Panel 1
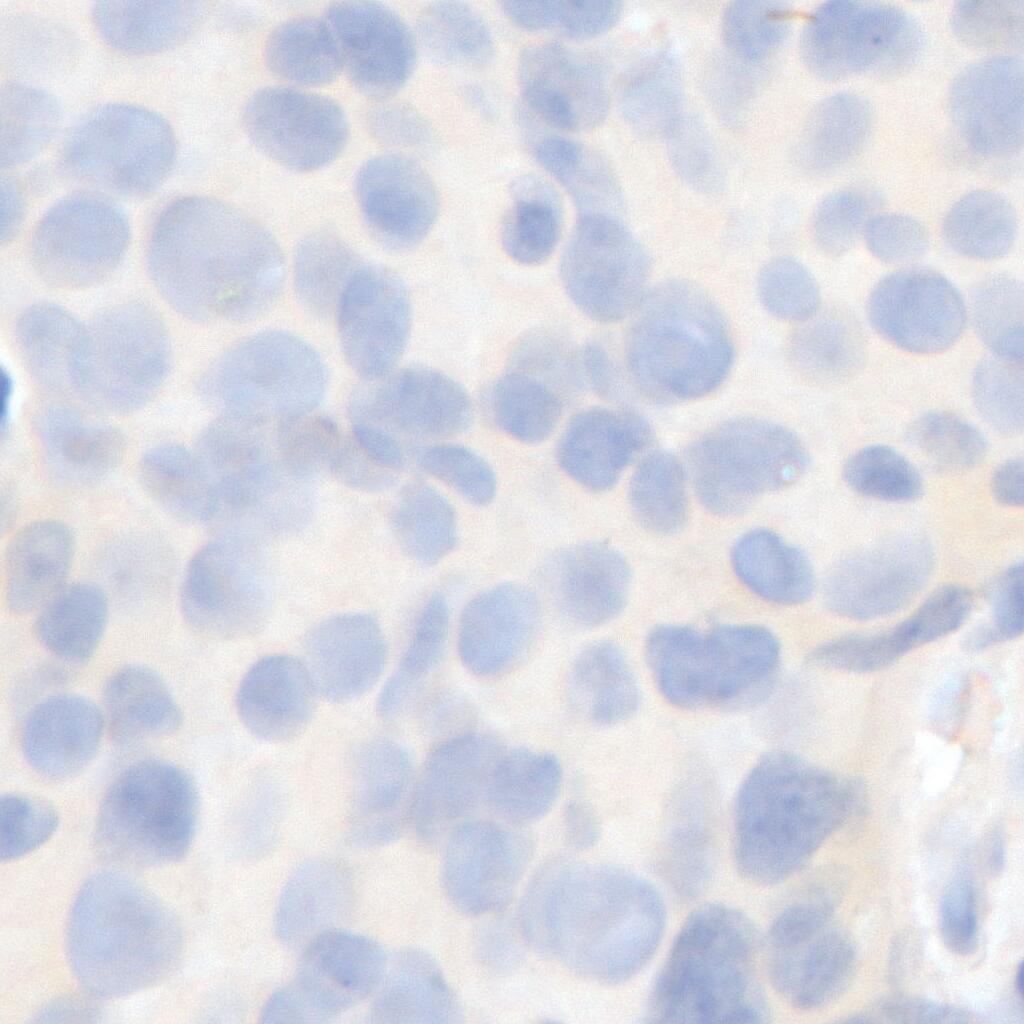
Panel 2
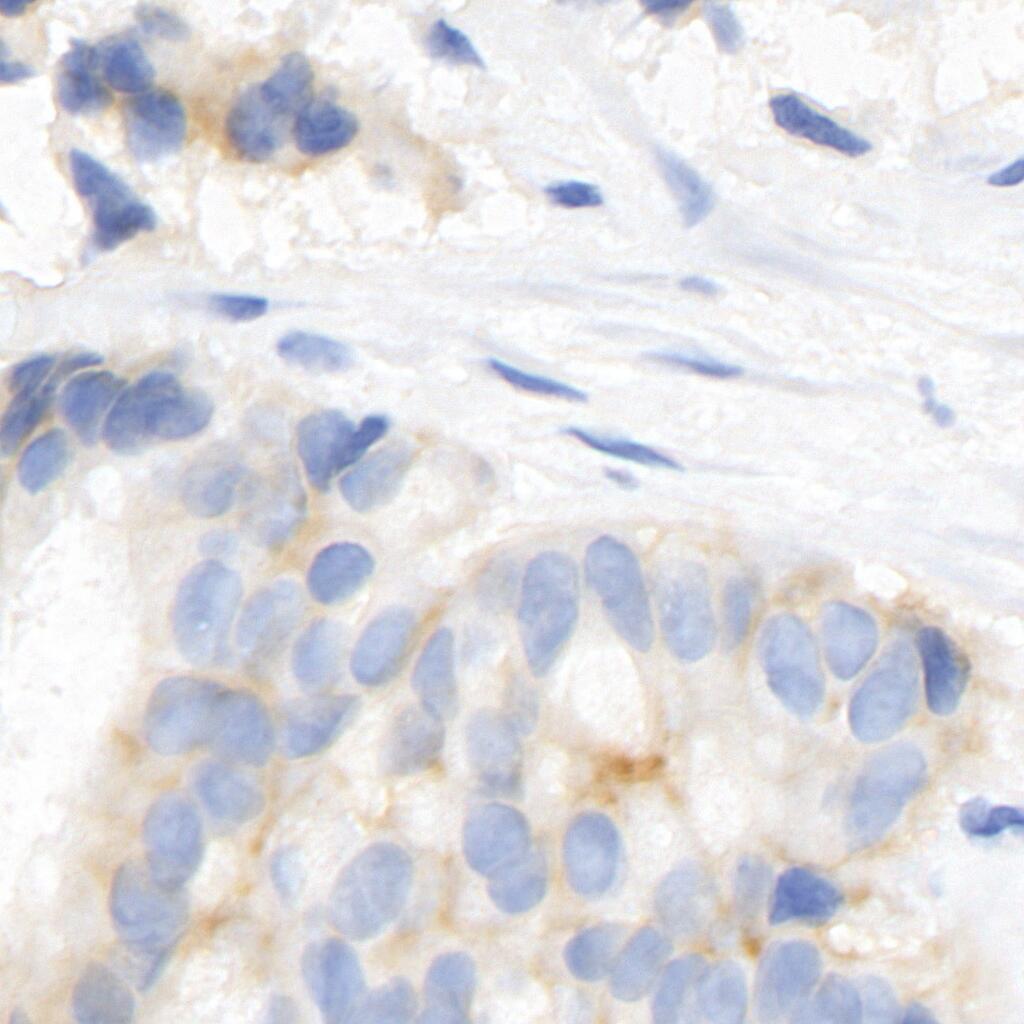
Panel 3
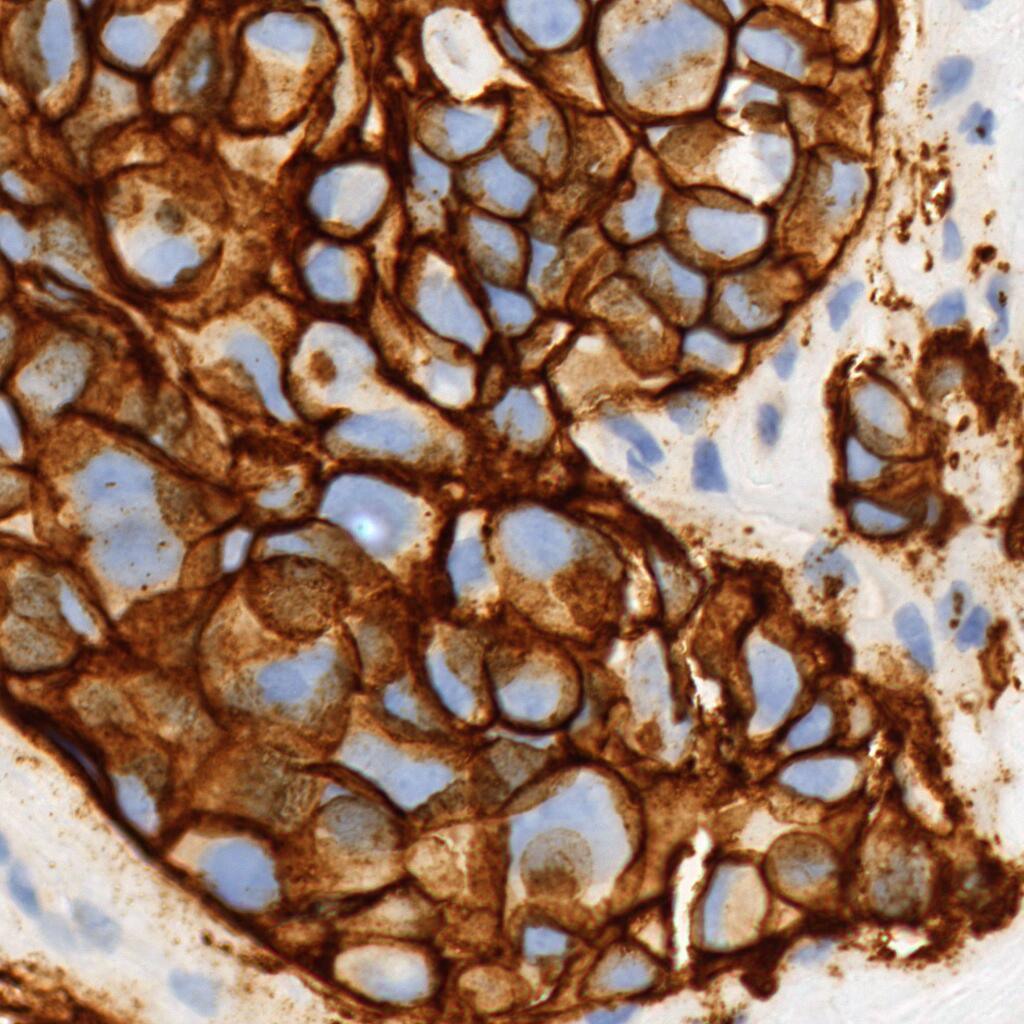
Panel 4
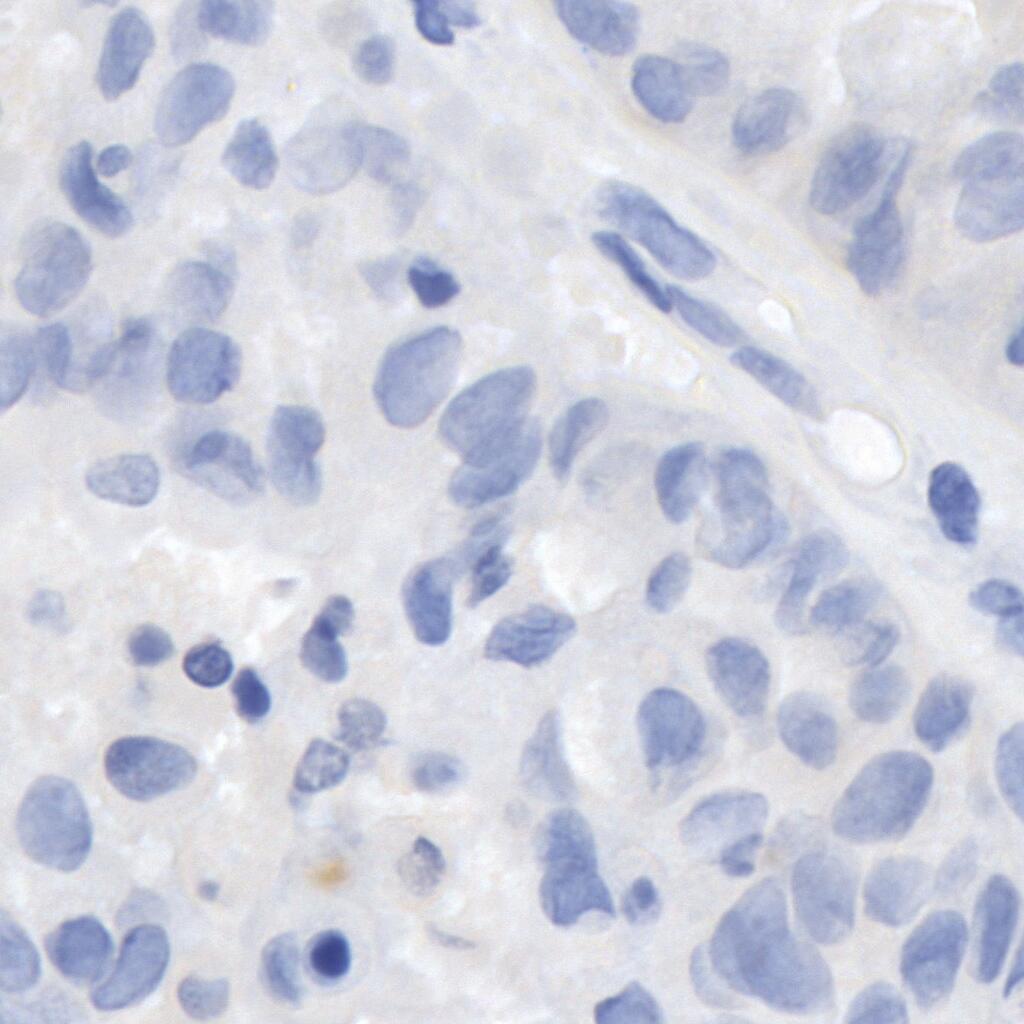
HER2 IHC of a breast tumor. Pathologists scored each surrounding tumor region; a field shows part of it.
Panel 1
IHC score of the tumor region: 0, negative.
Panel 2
The region is negative for HER2 by immunohistochemistry (score 1+).
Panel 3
The region scores 3+, a score defined as intense, complete circumferential membrane staining in over 10% of tumor cells. The result is positive.
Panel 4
IHC score of the tumor region: 0, negative.